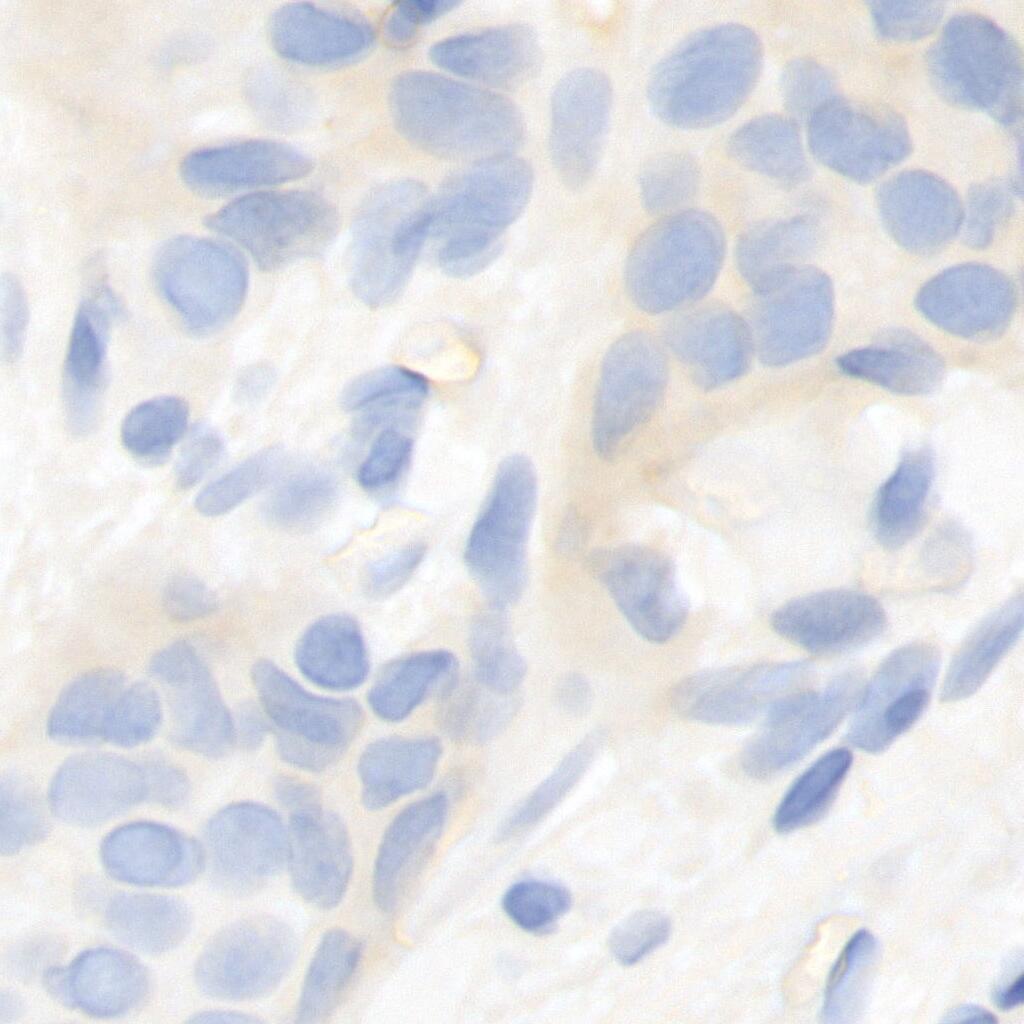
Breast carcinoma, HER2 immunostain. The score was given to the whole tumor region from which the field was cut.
Region's HER2 IHC score: 0, negative.